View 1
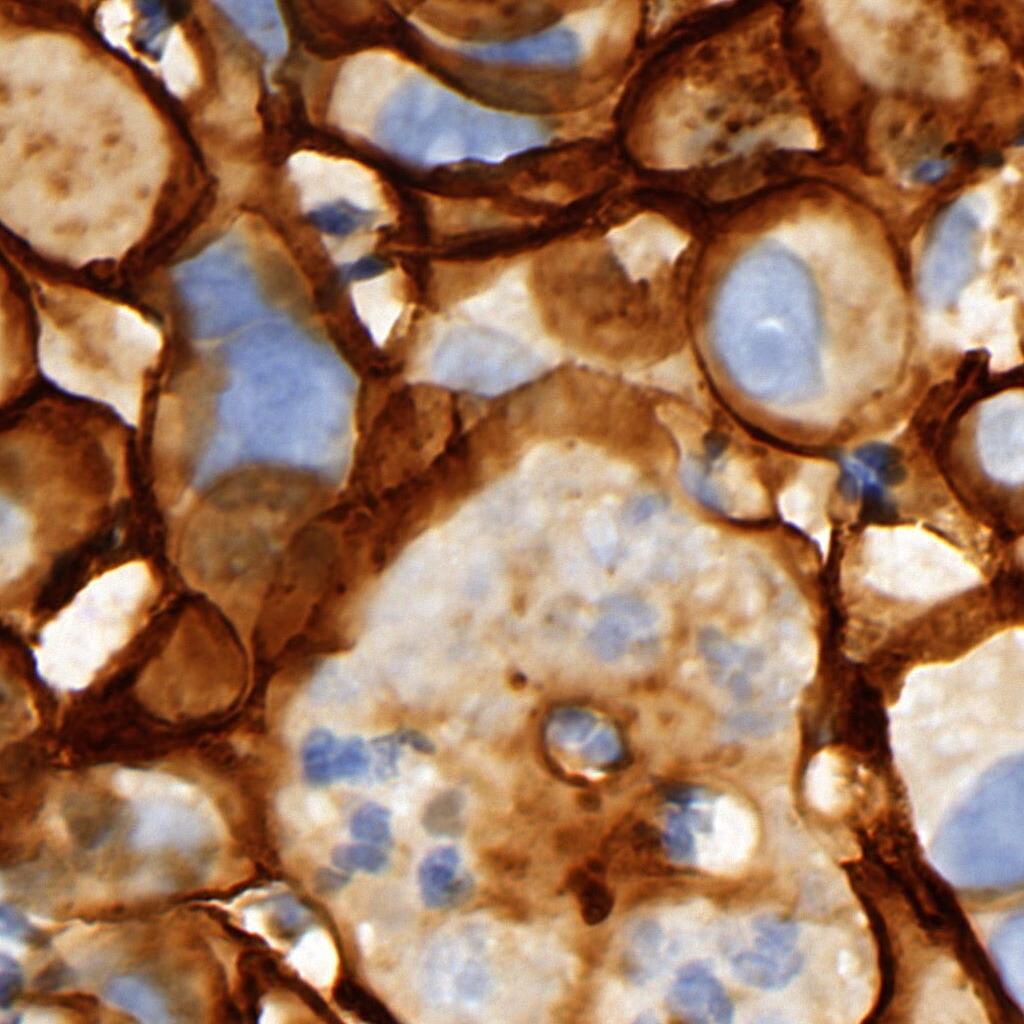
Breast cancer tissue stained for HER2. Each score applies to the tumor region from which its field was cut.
IHC score of the tumor region: 3+, positive.
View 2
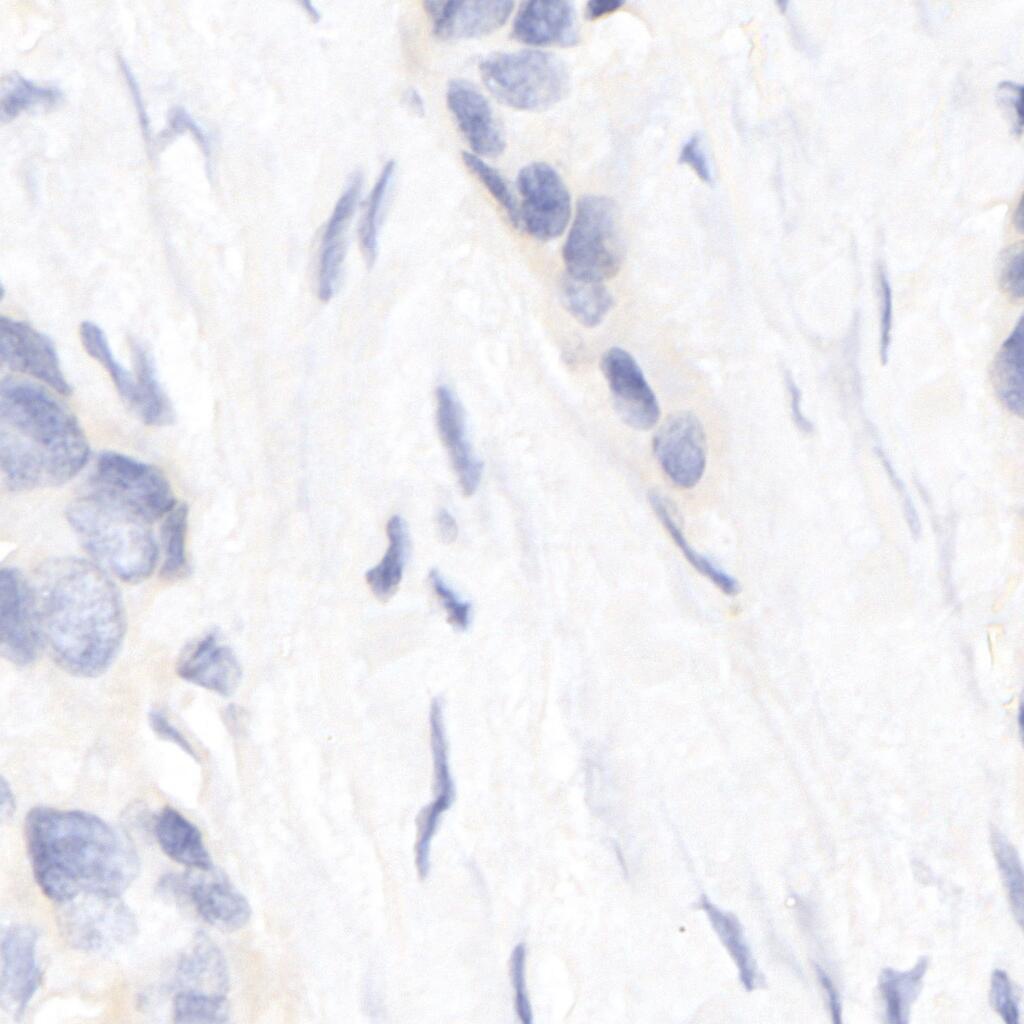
The region scores 0, which is negative.